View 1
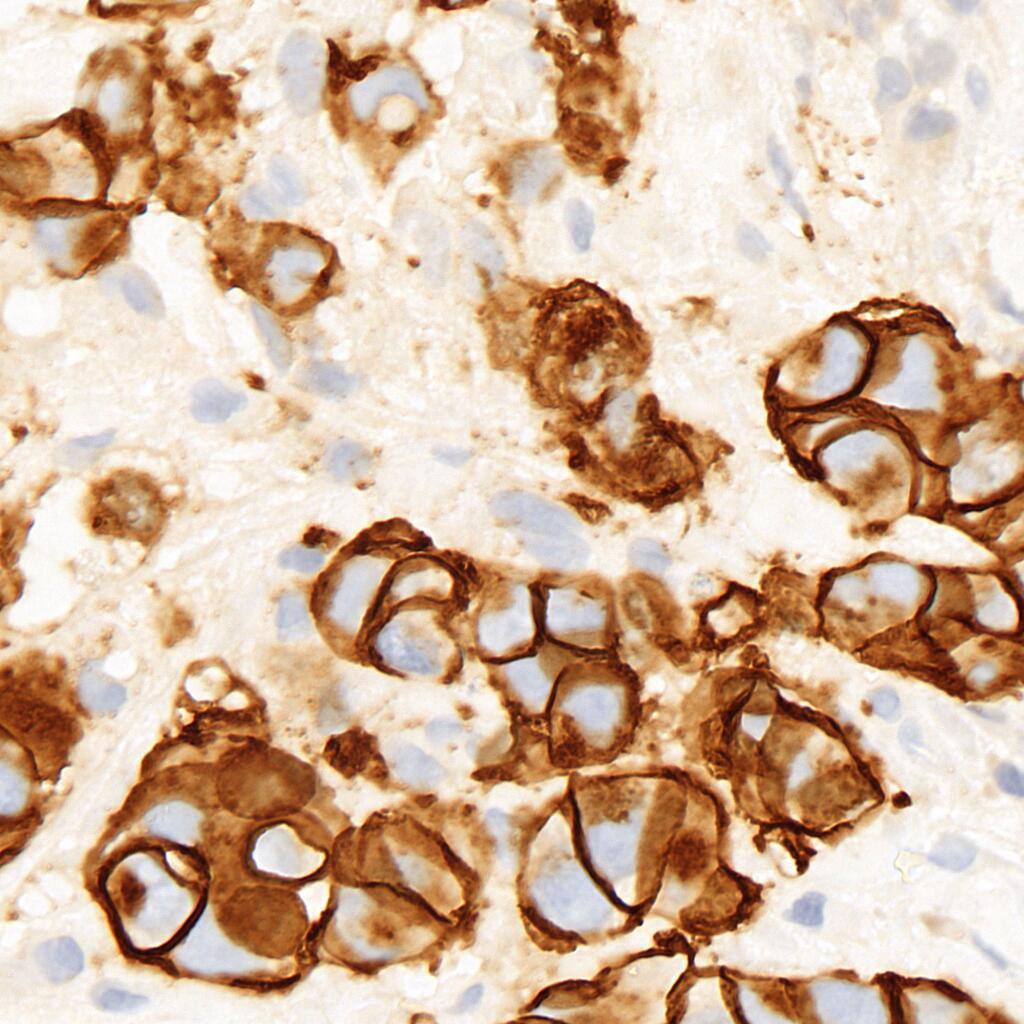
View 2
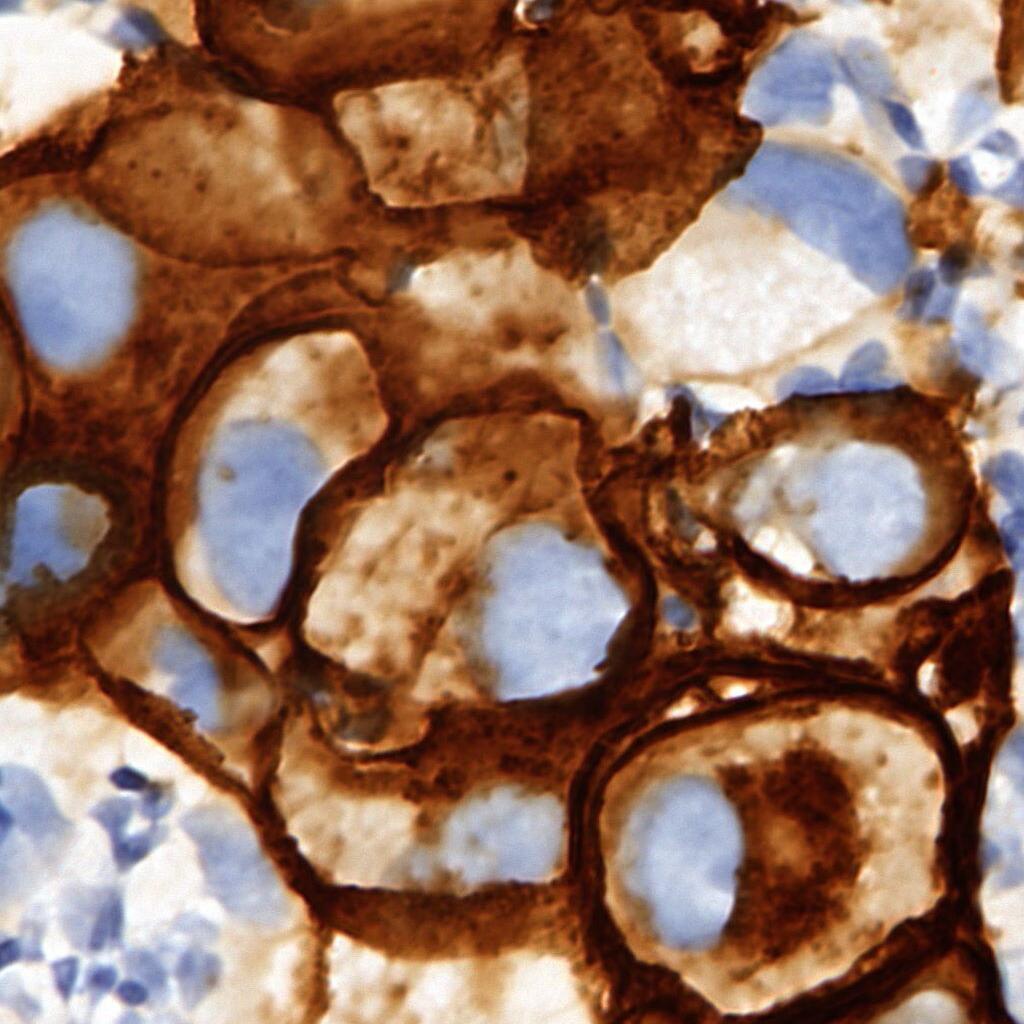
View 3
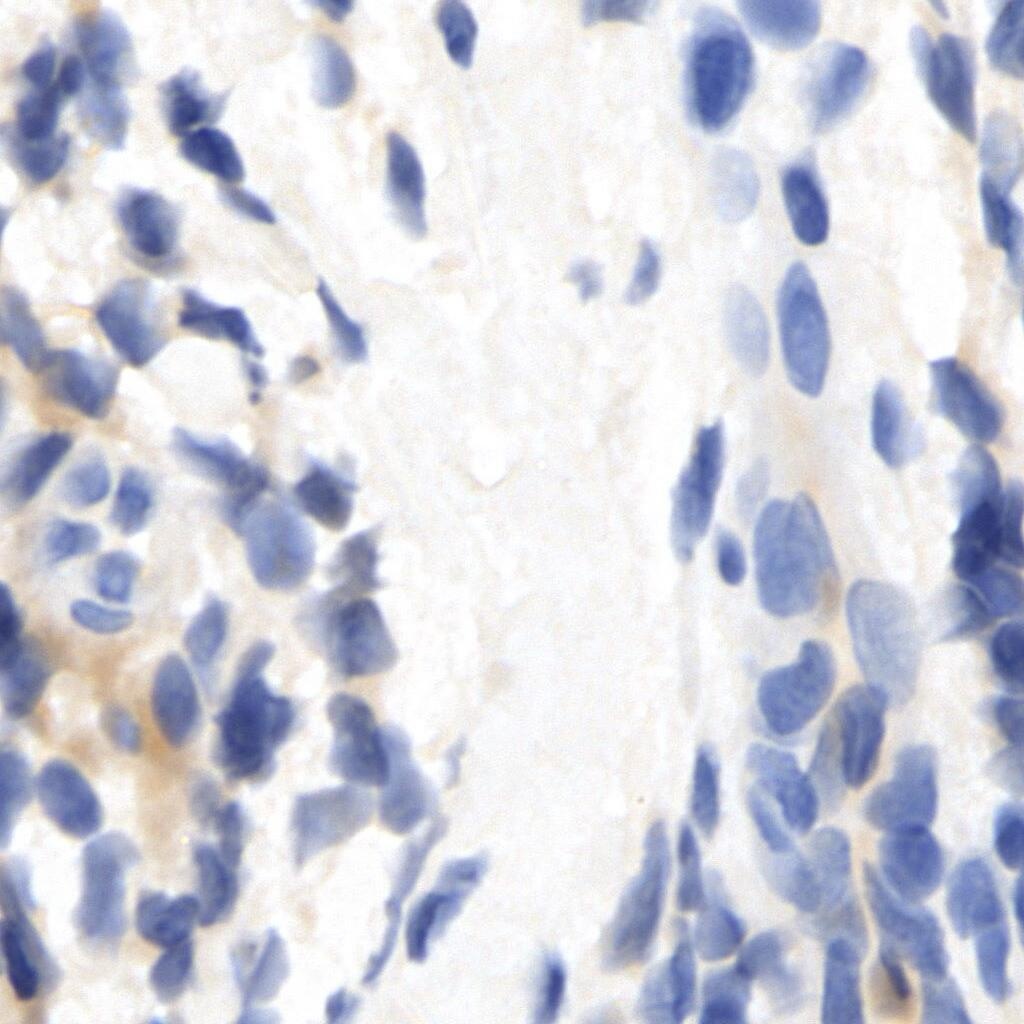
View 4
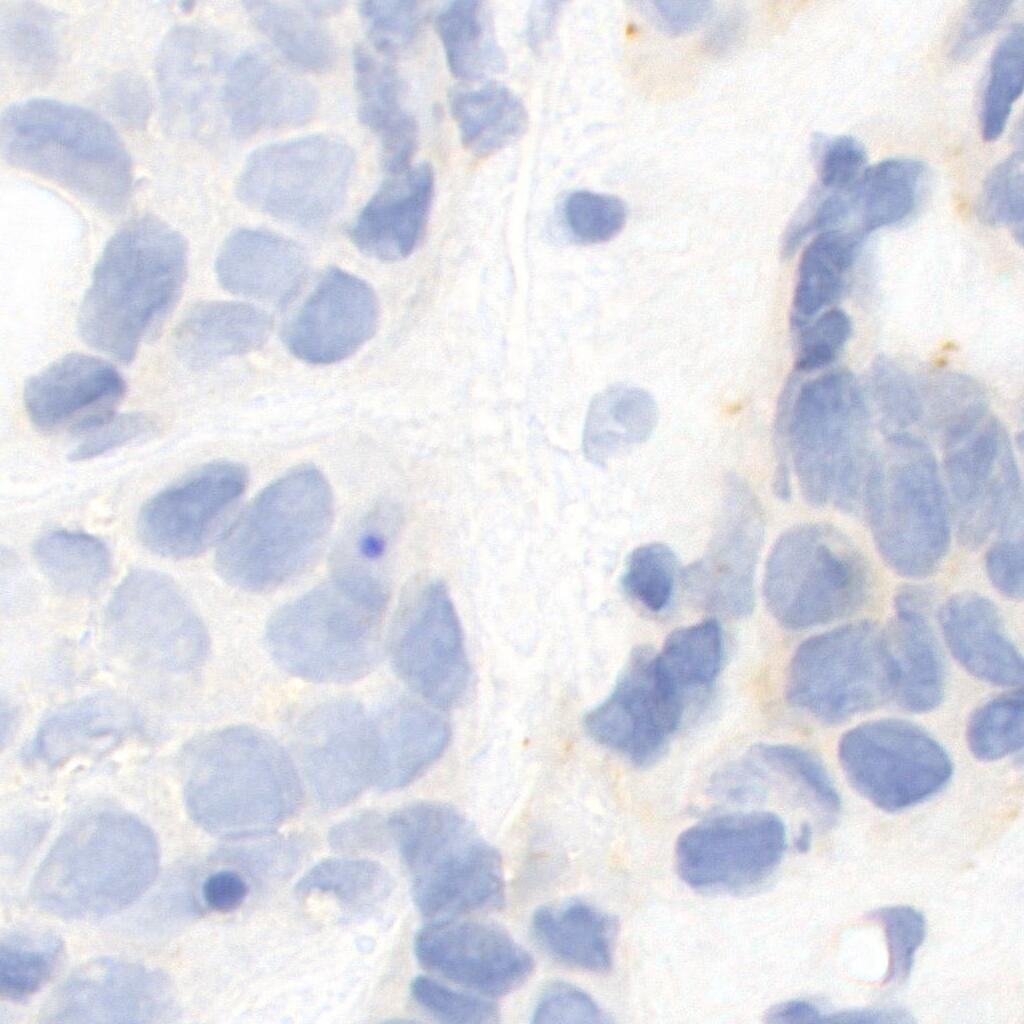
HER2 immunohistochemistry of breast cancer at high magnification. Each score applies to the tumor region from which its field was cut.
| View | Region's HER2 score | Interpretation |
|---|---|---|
| 1 | 3+ | positive |
| 2 | 3+ | positive |
| 3 | 0 | negative |
| 4 | 0 | negative |